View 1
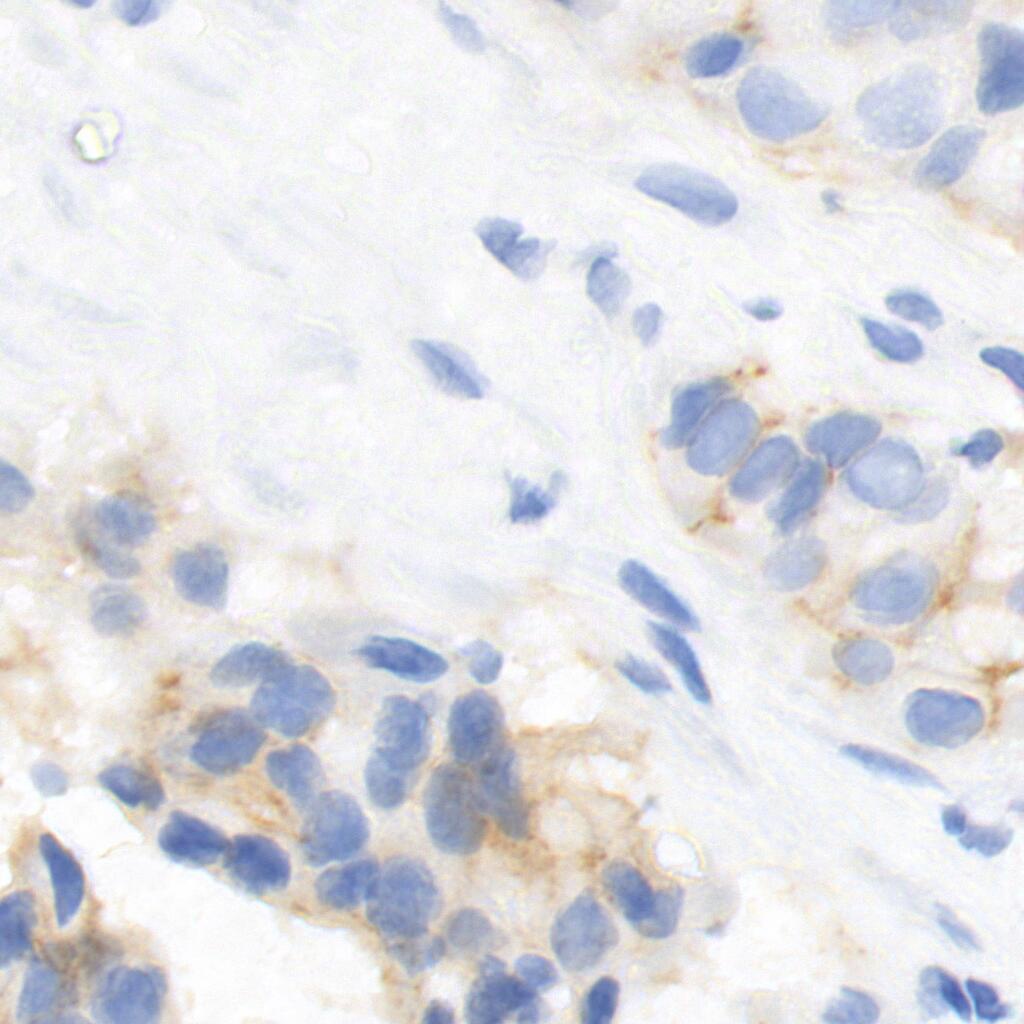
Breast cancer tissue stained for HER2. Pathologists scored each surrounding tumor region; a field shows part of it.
{"region_her2_ihc_score": "1+", "interpretation": "negative"}
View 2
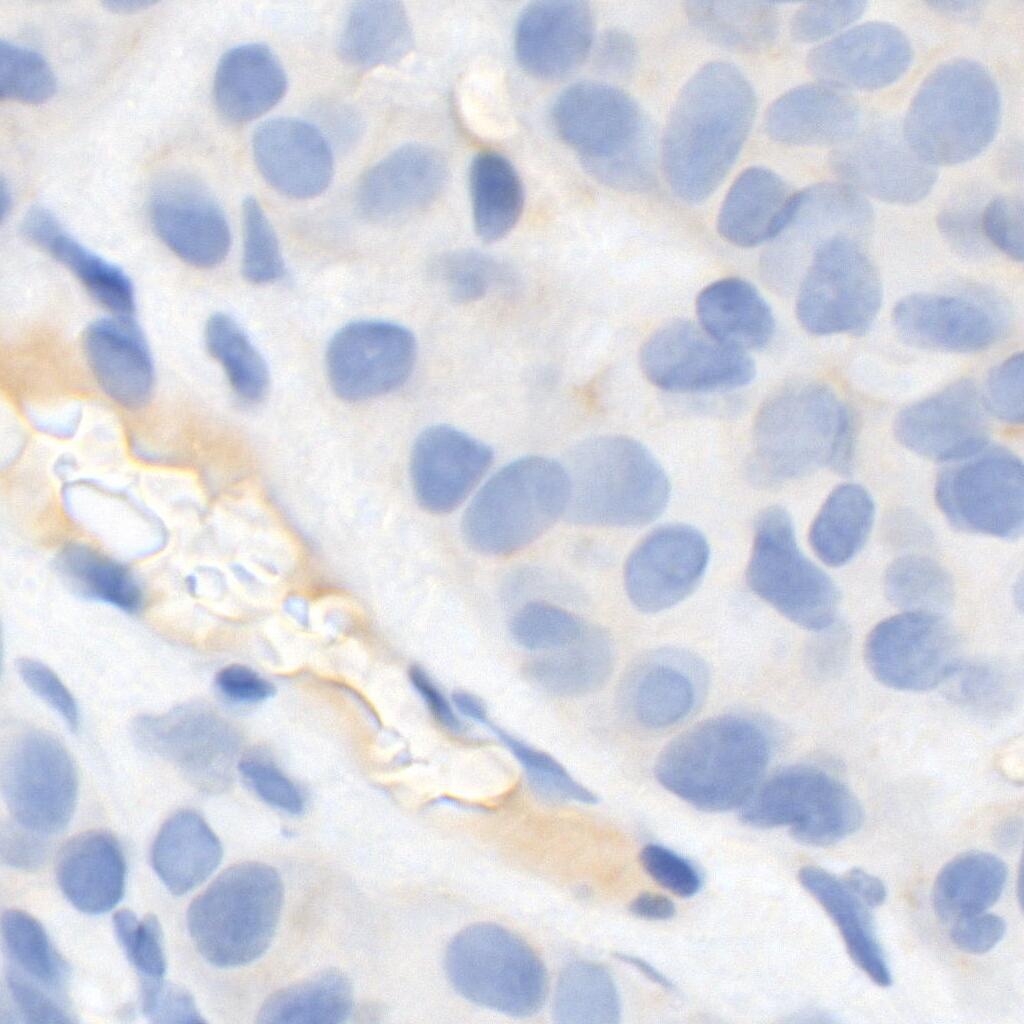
{"region_her2_ihc_score": "0", "interpretation": "negative"}